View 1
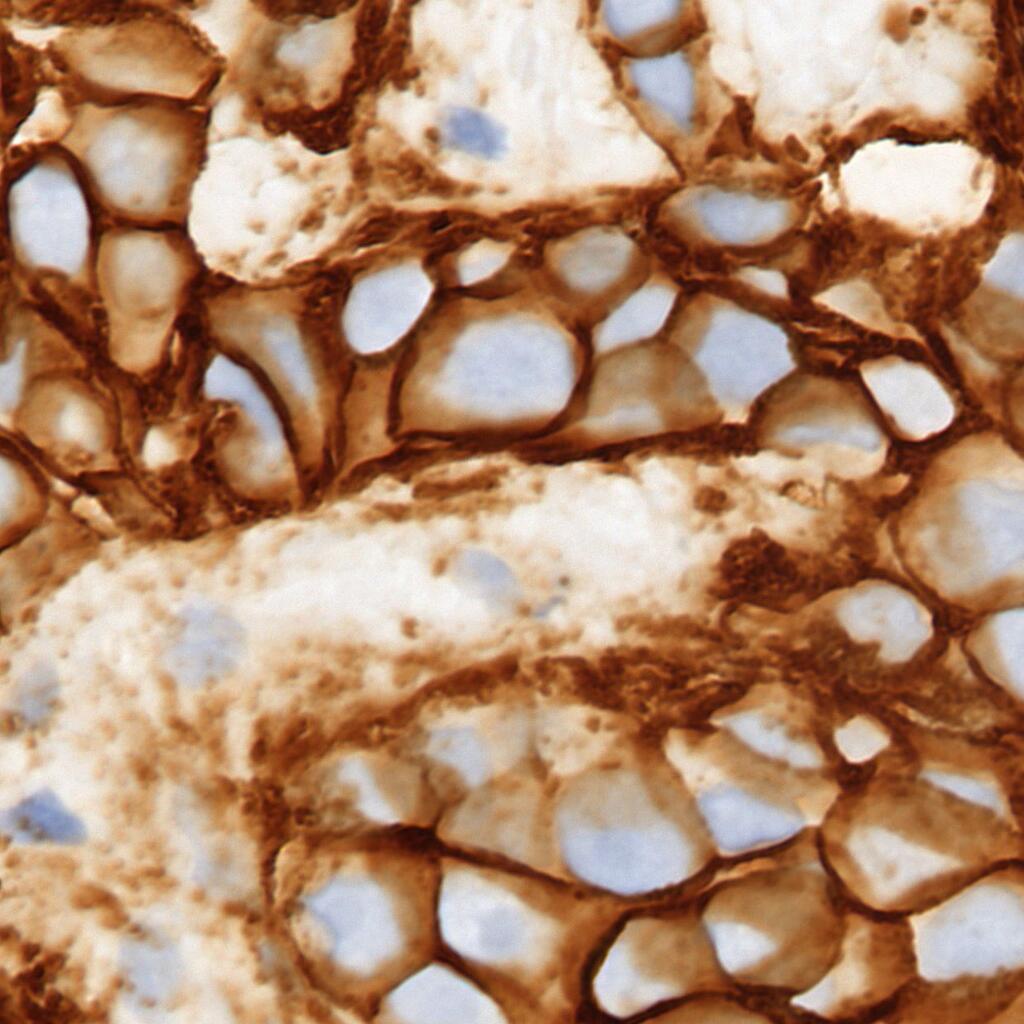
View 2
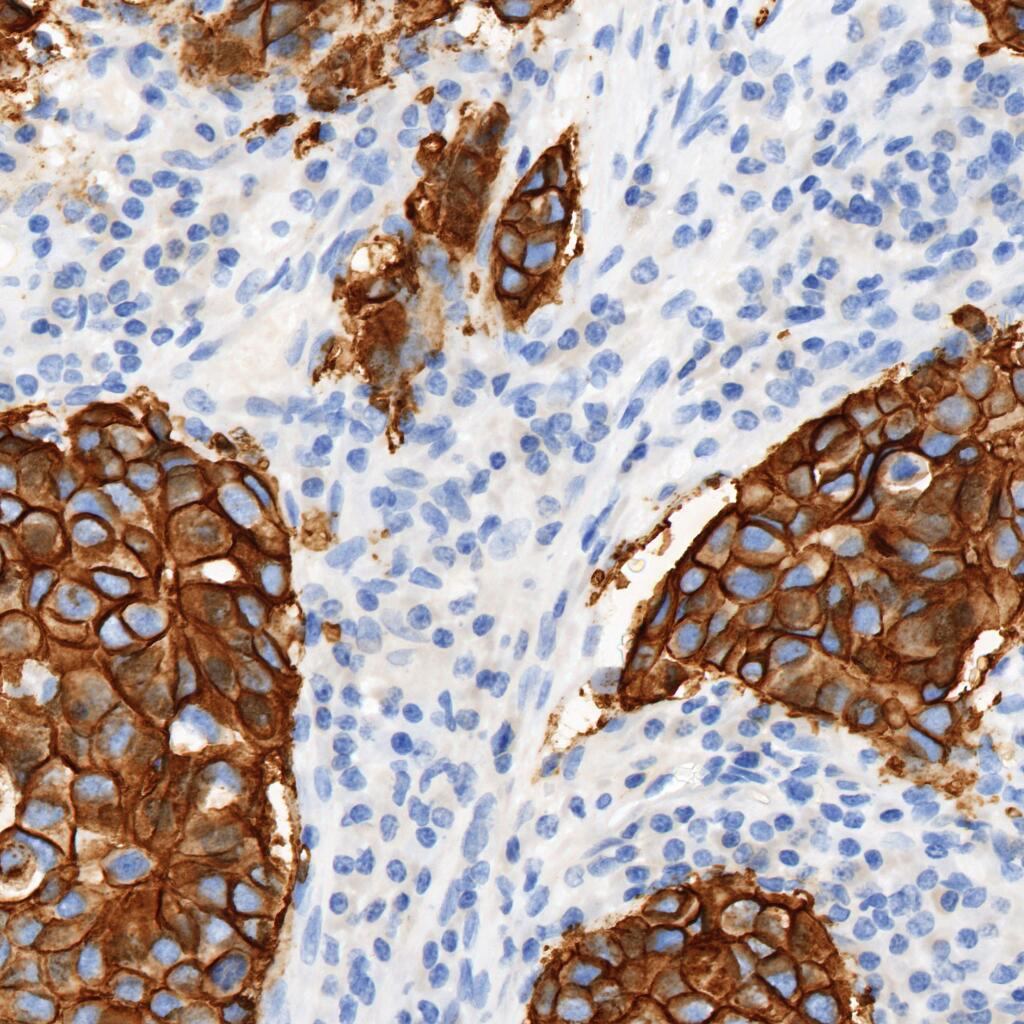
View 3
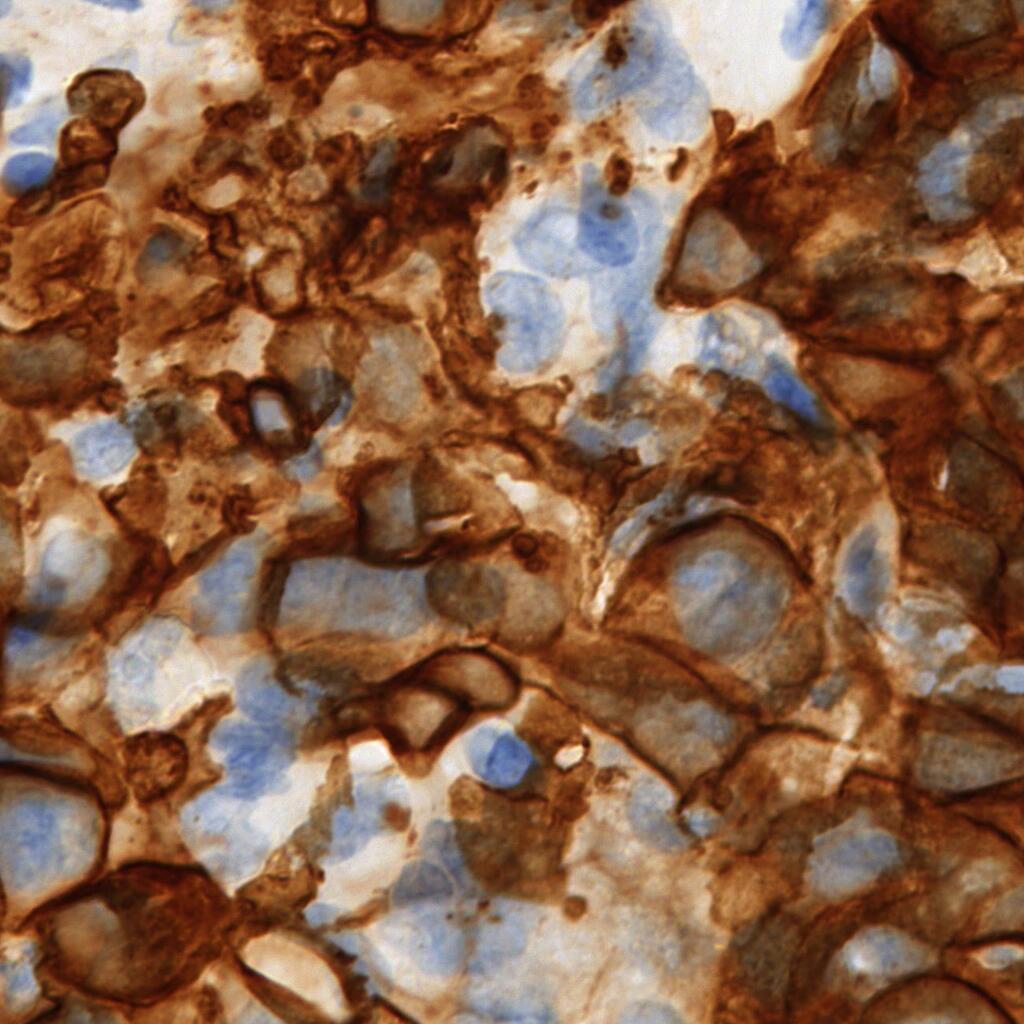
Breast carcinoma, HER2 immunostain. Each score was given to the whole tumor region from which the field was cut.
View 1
Region's HER2 IHC score: 3+
Interpretation: positive
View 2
HER2 score of the region: 3+
Interpretation: positive
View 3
HER2 score of the region: 3+
Interpretation: positive